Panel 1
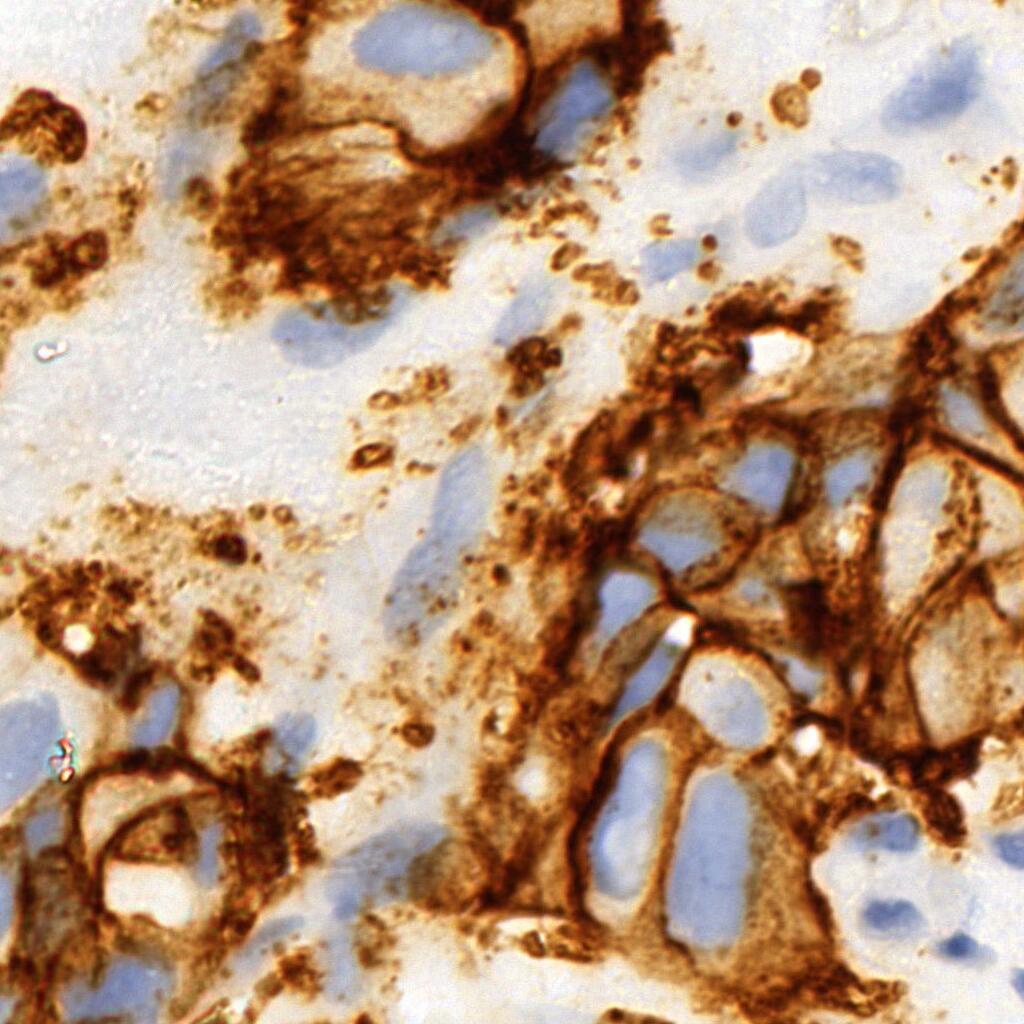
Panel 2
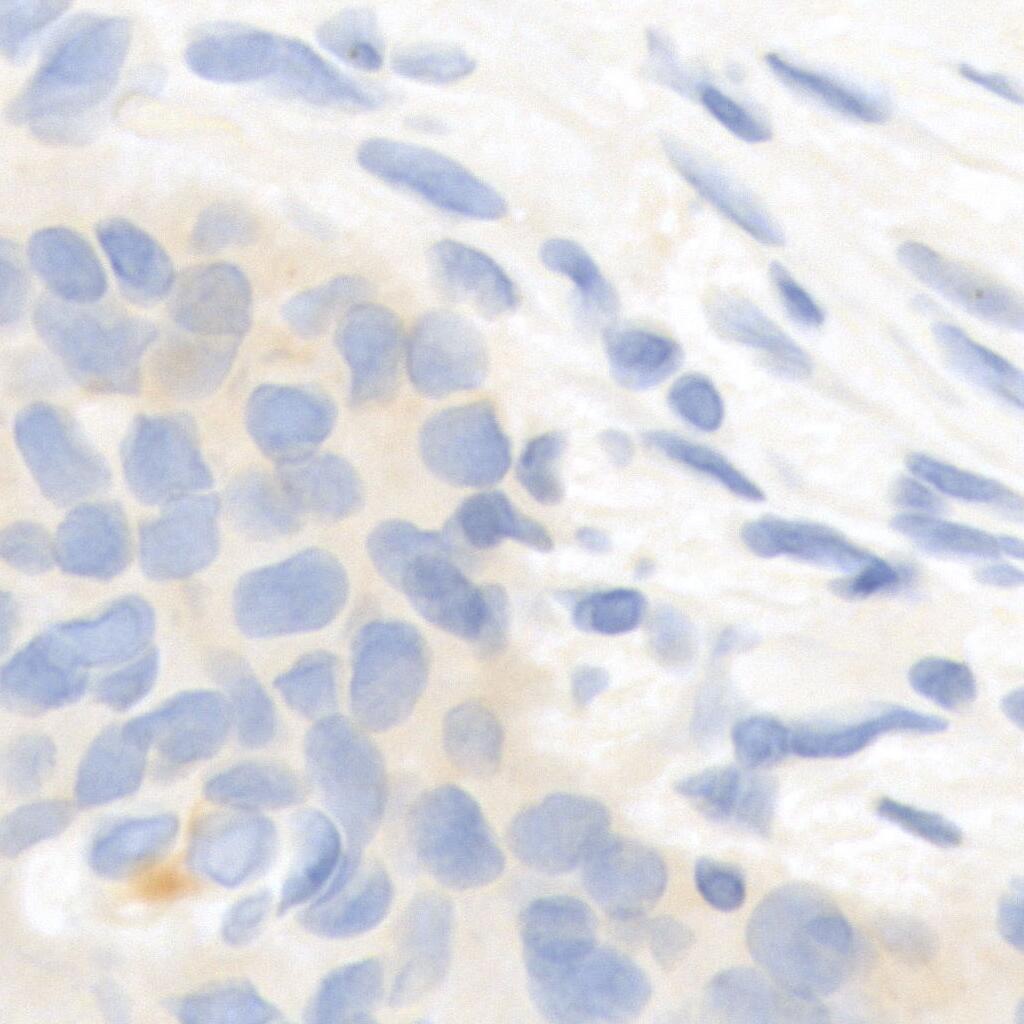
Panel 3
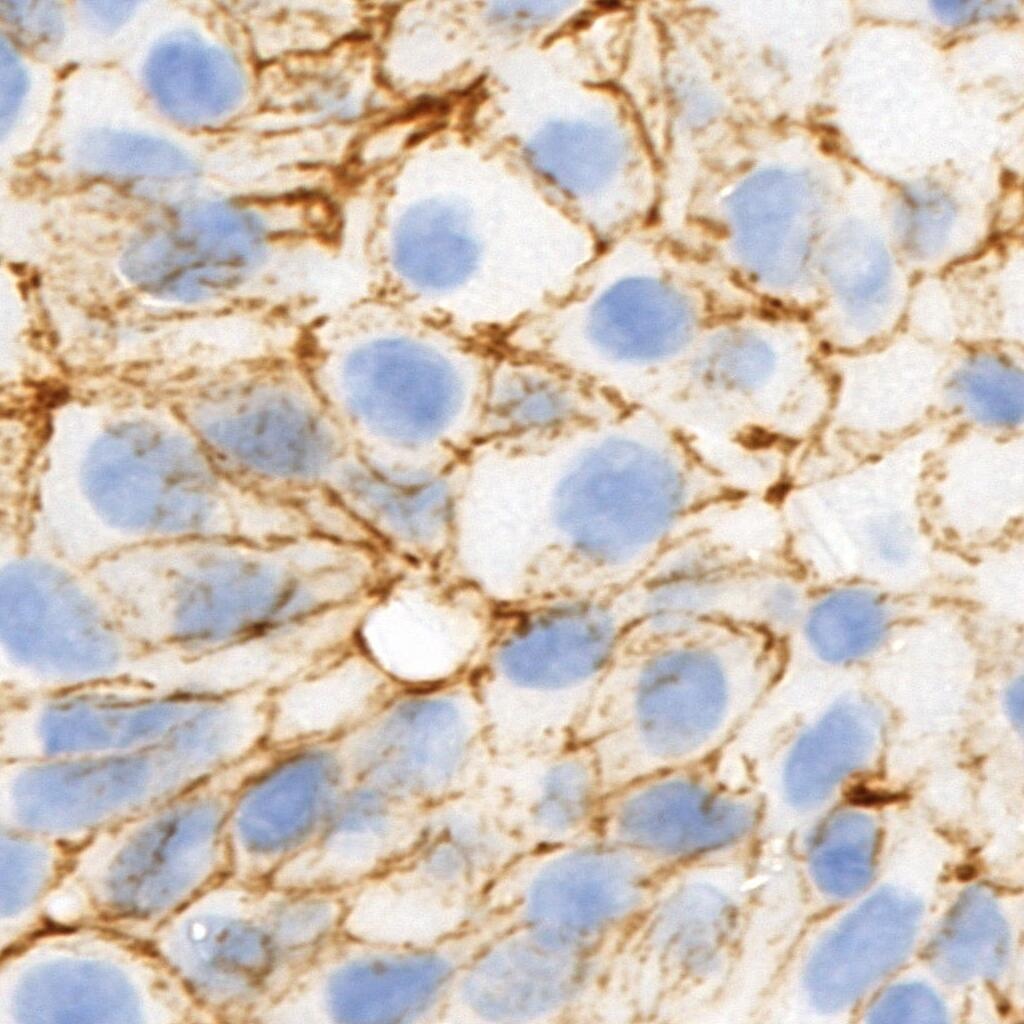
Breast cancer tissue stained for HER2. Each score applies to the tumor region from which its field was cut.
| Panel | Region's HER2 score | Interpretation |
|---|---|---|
| 1 | 3+ | positive |
| 2 | 0 | negative |
| 3 | 2+ | equivocal |